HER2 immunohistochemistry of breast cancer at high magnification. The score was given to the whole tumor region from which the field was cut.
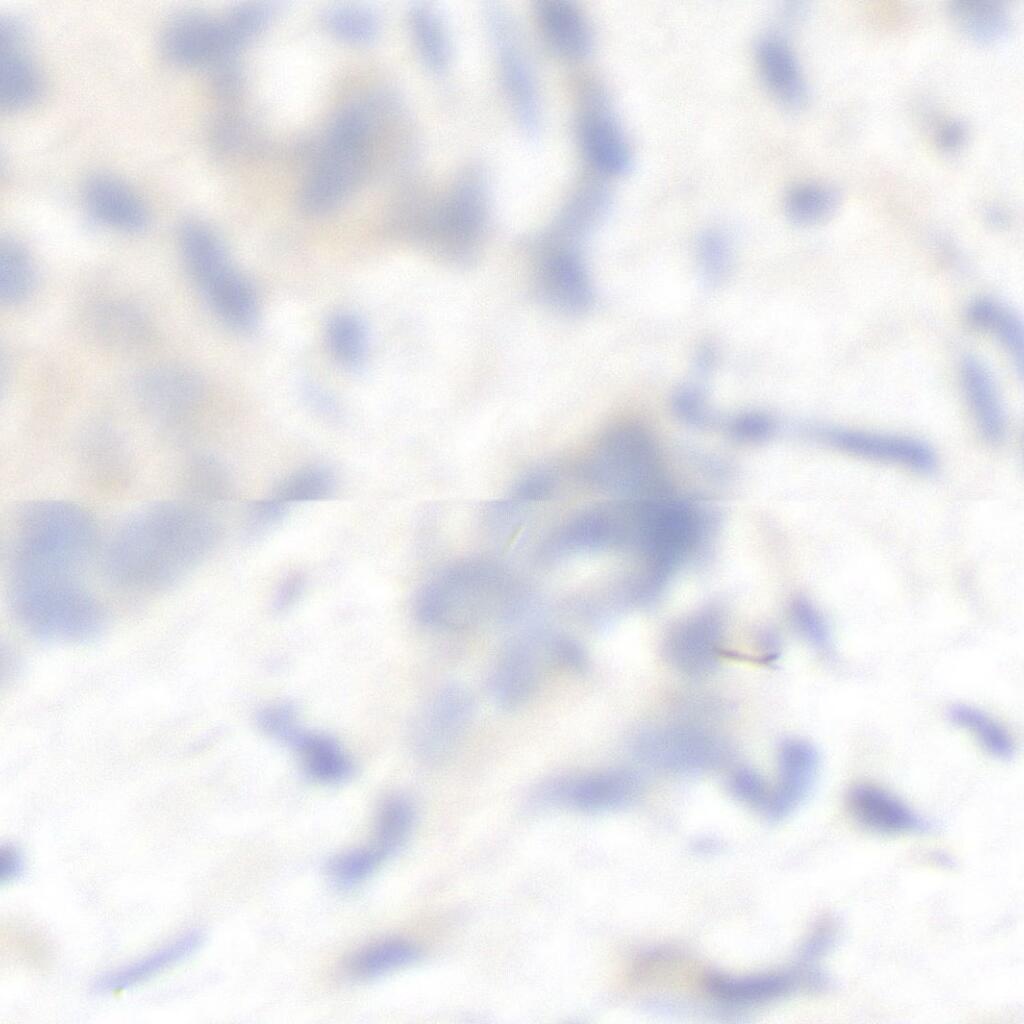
{"region_her2_score": "0", "interpretation": "negative"}